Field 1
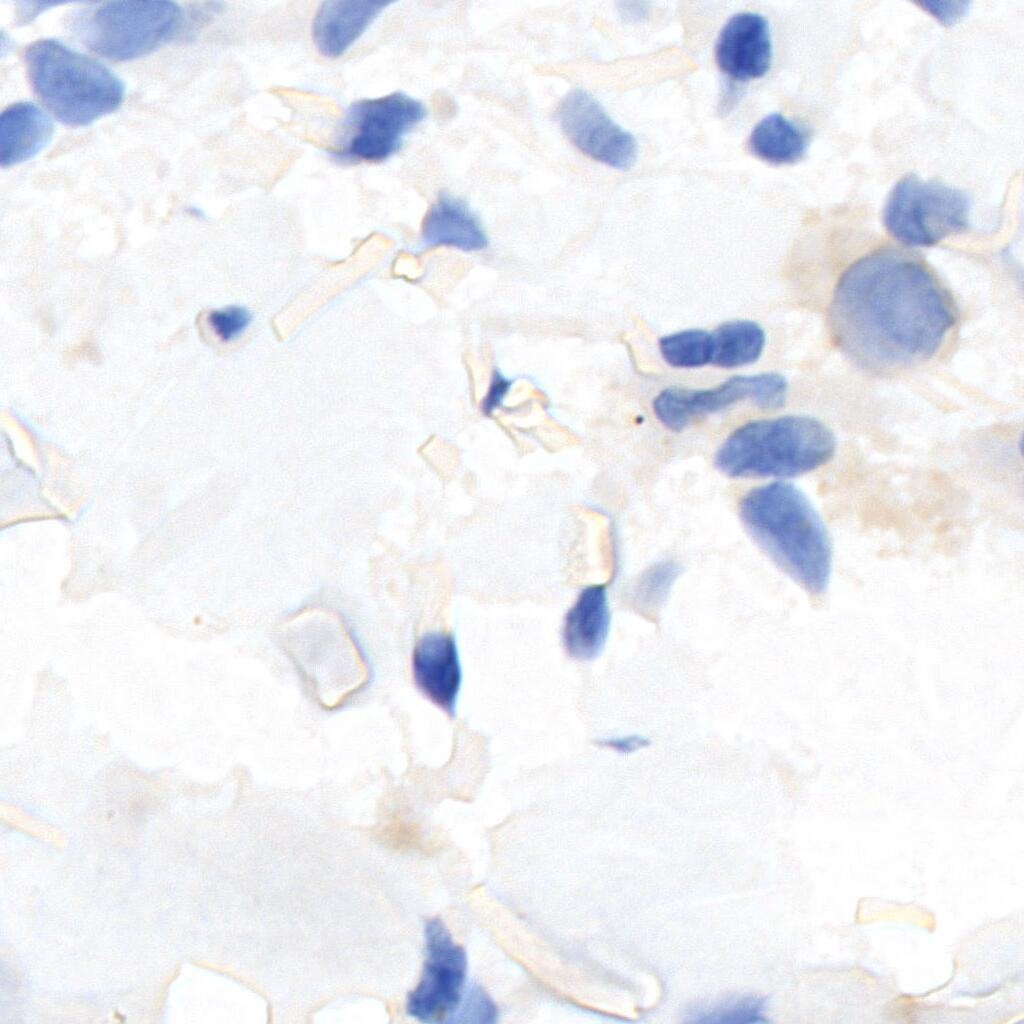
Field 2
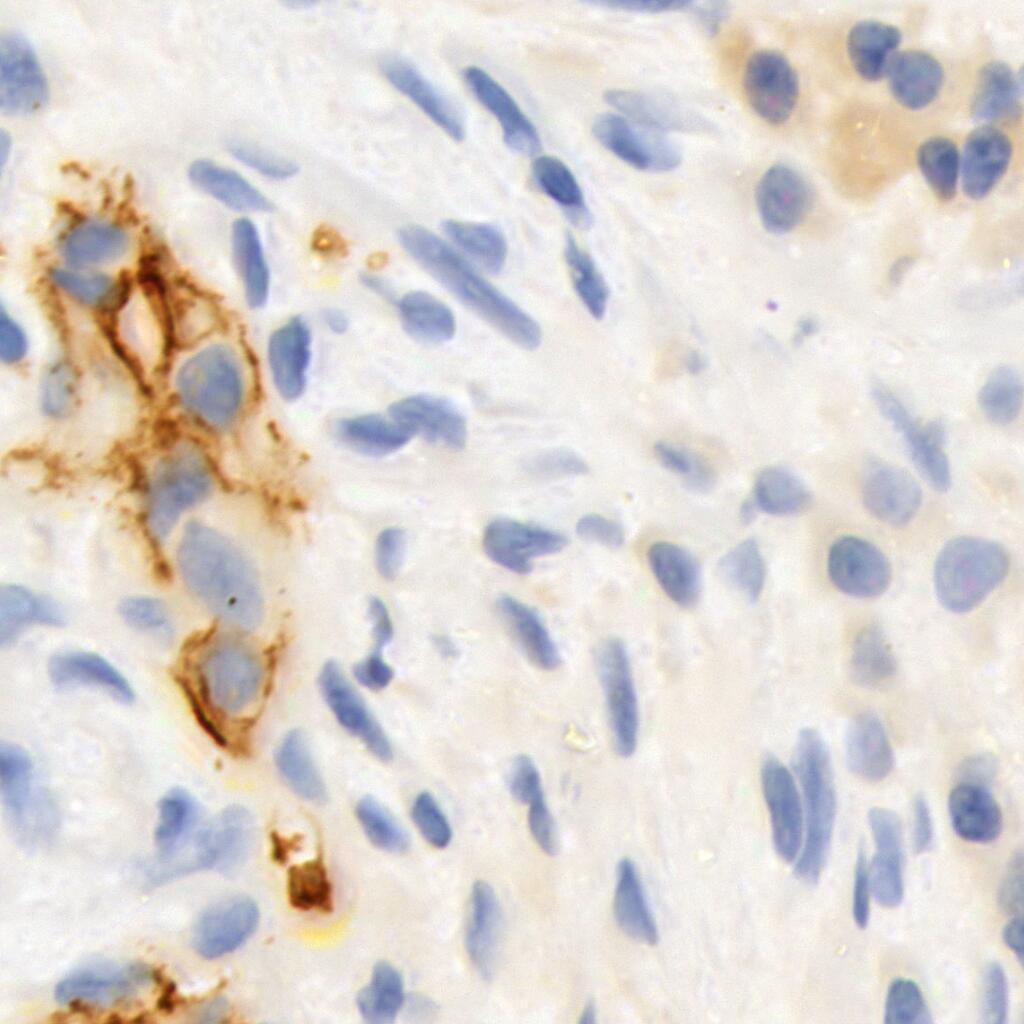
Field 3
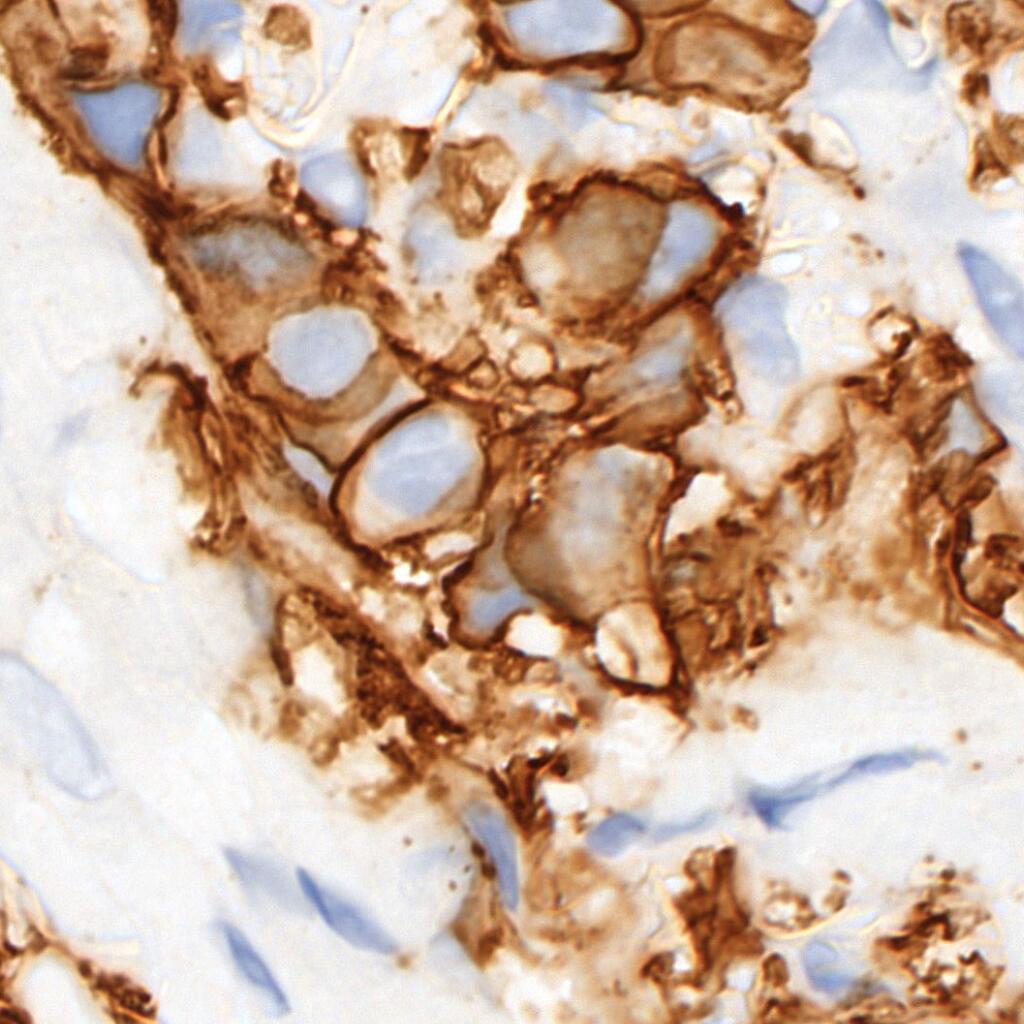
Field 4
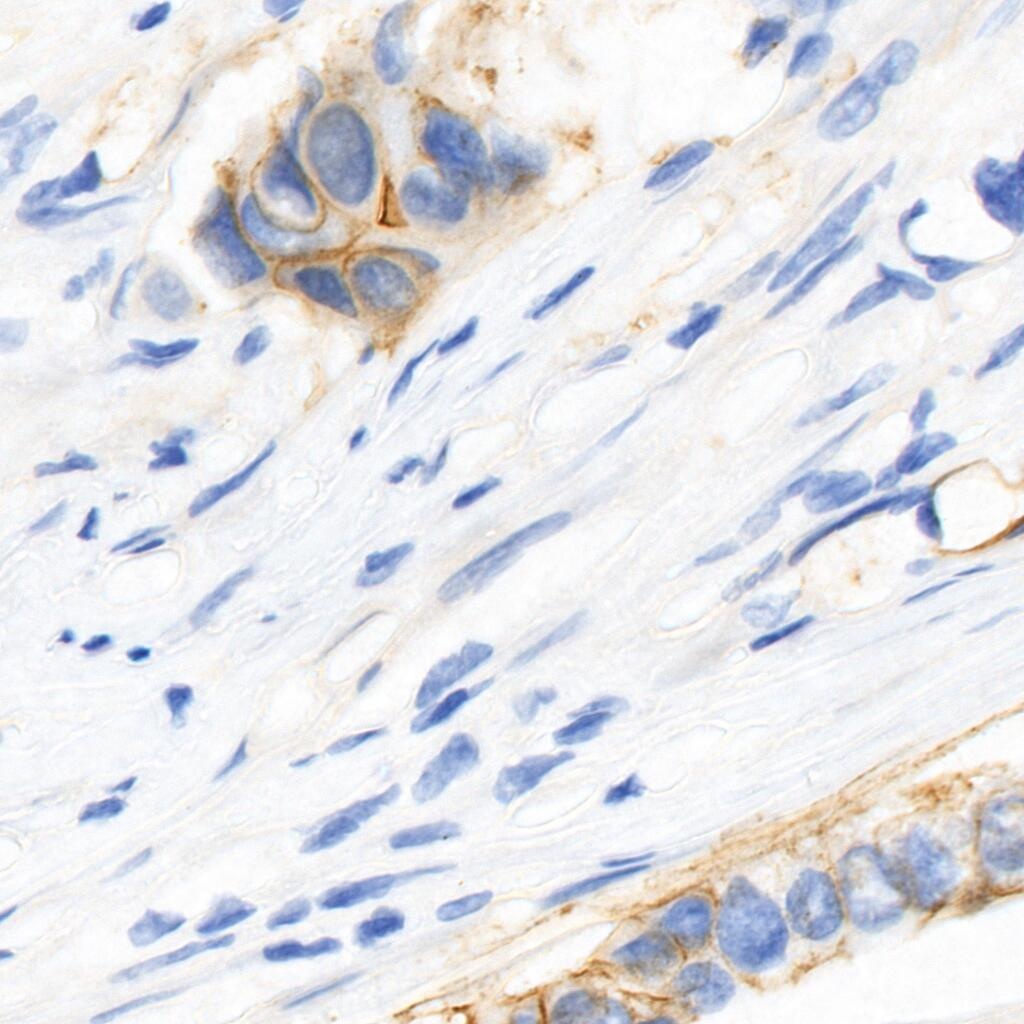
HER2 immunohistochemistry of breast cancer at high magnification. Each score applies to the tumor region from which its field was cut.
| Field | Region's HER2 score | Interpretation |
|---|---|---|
| 1 | 0 | negative |
| 2 | 1+ | negative |
| 3 | 3+ | positive |
| 4 | 2+ | equivocal |